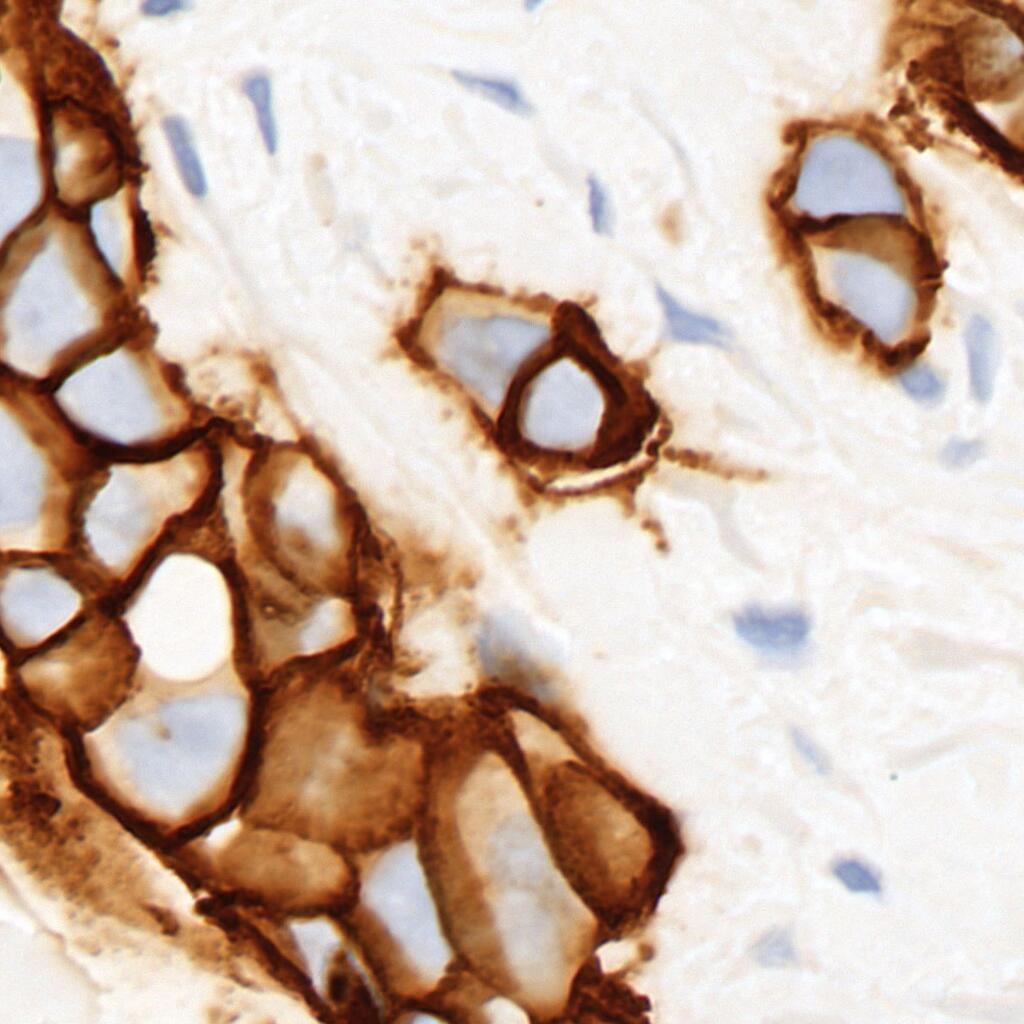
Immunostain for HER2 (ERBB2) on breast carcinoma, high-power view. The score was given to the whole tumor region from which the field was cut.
Region's HER2 IHC score: 3+ (positive).